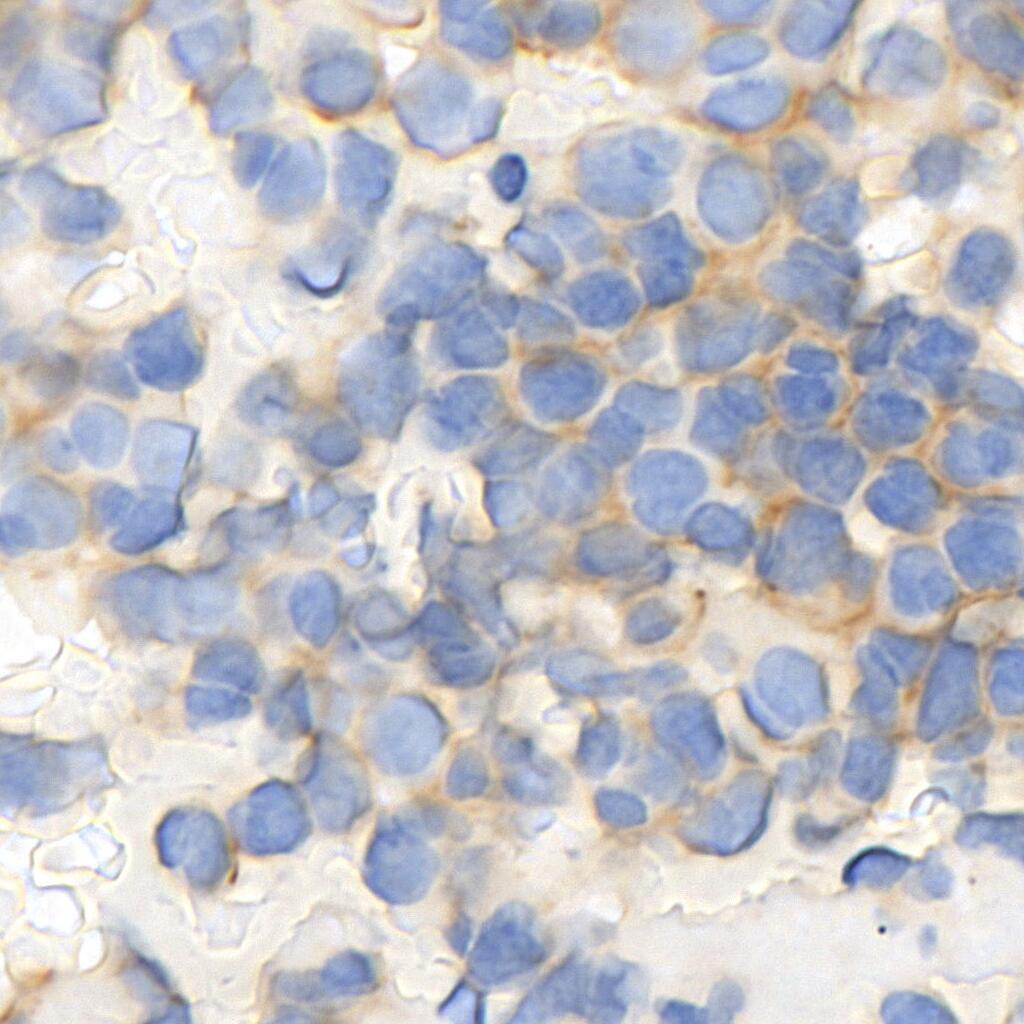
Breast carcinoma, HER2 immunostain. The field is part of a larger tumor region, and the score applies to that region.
HER2 score of the region: 1+
Interpretation: negative